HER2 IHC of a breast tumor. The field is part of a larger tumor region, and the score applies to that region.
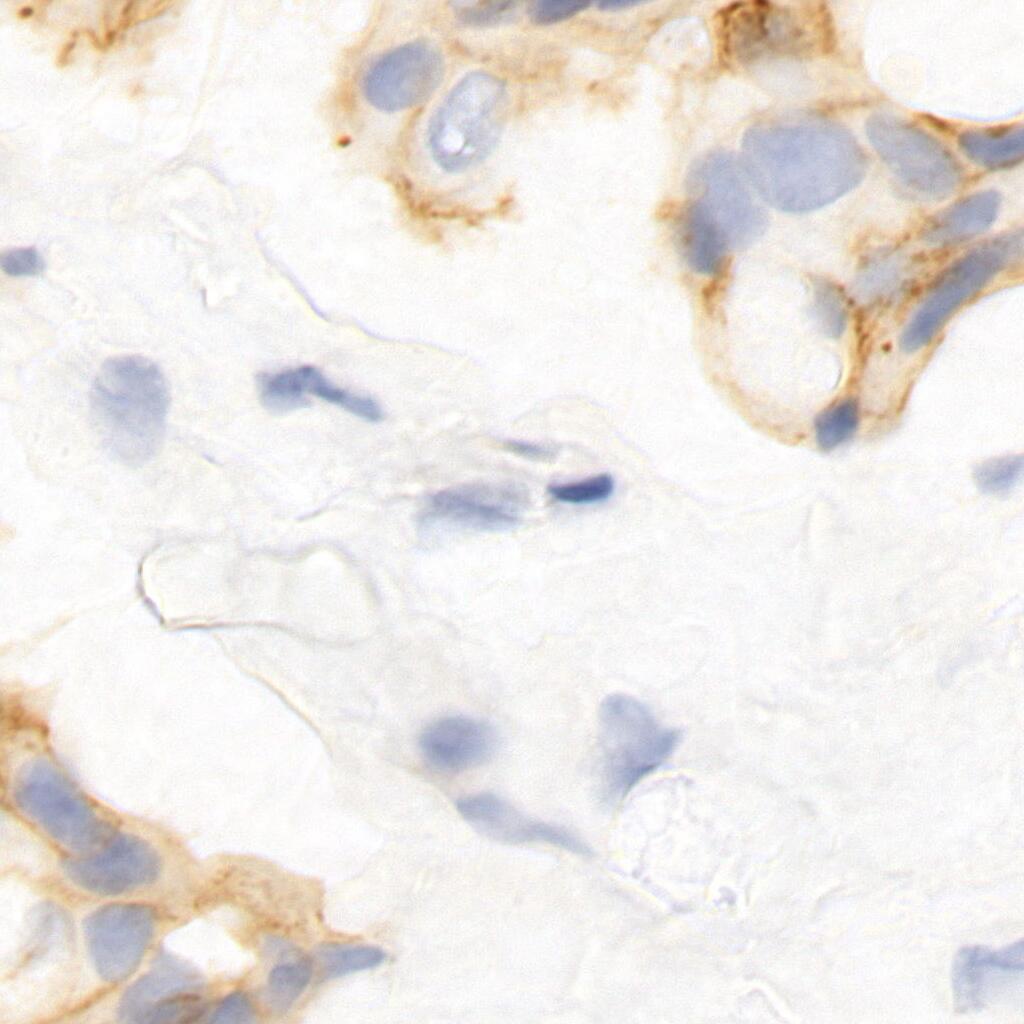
{"region_her2_score": "1+", "interpretation": "negative"}